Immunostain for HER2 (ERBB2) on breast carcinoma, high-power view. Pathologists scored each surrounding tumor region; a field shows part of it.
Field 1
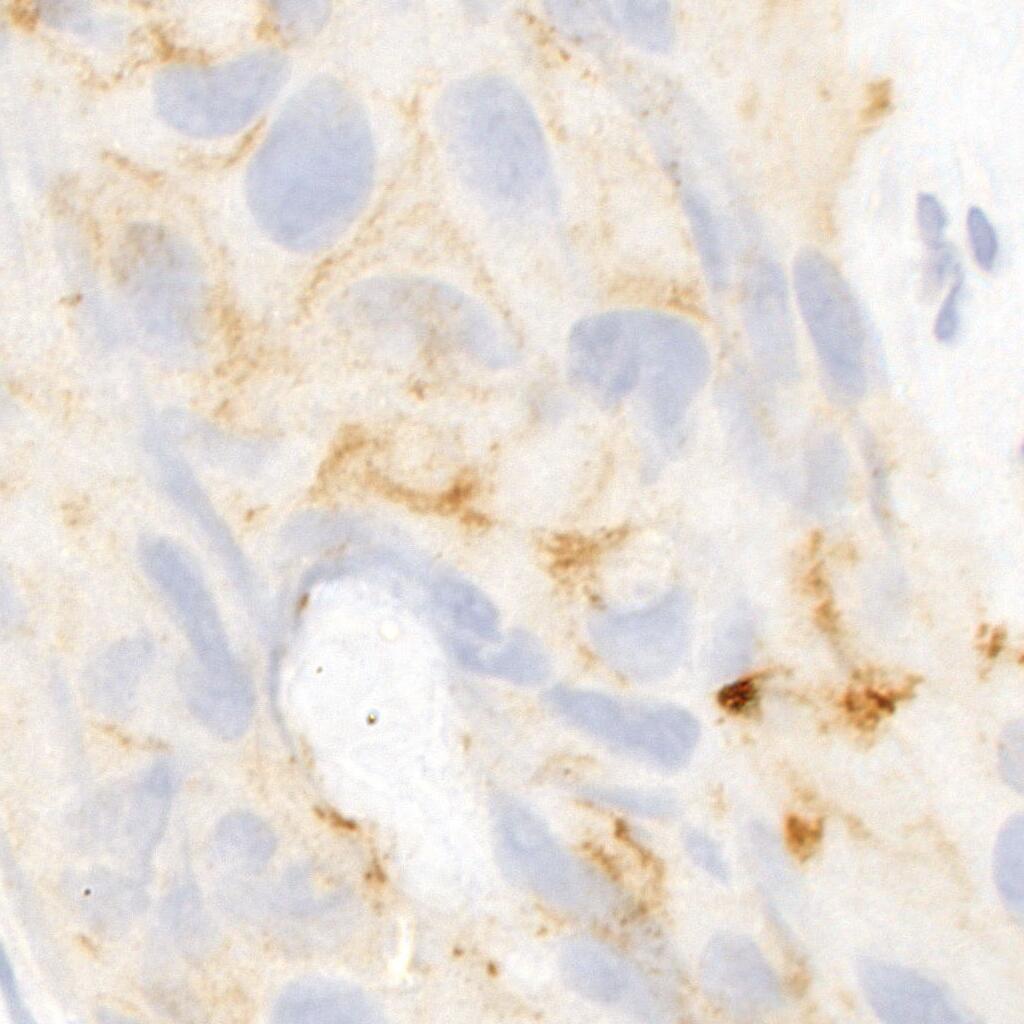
{"region_her2_ihc_score": "1+", "interpretation": "negative"}
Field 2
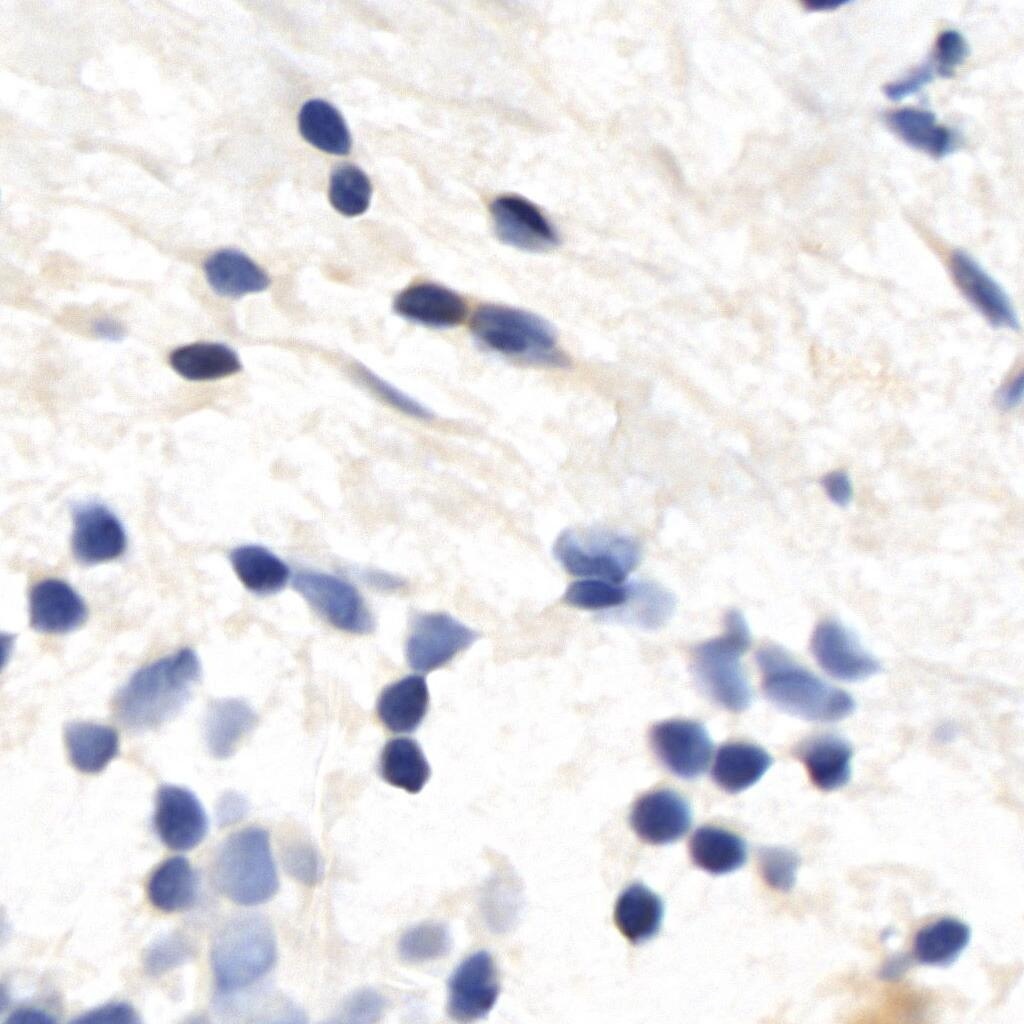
{"region_her2_score": "0", "interpretation": "negative"}